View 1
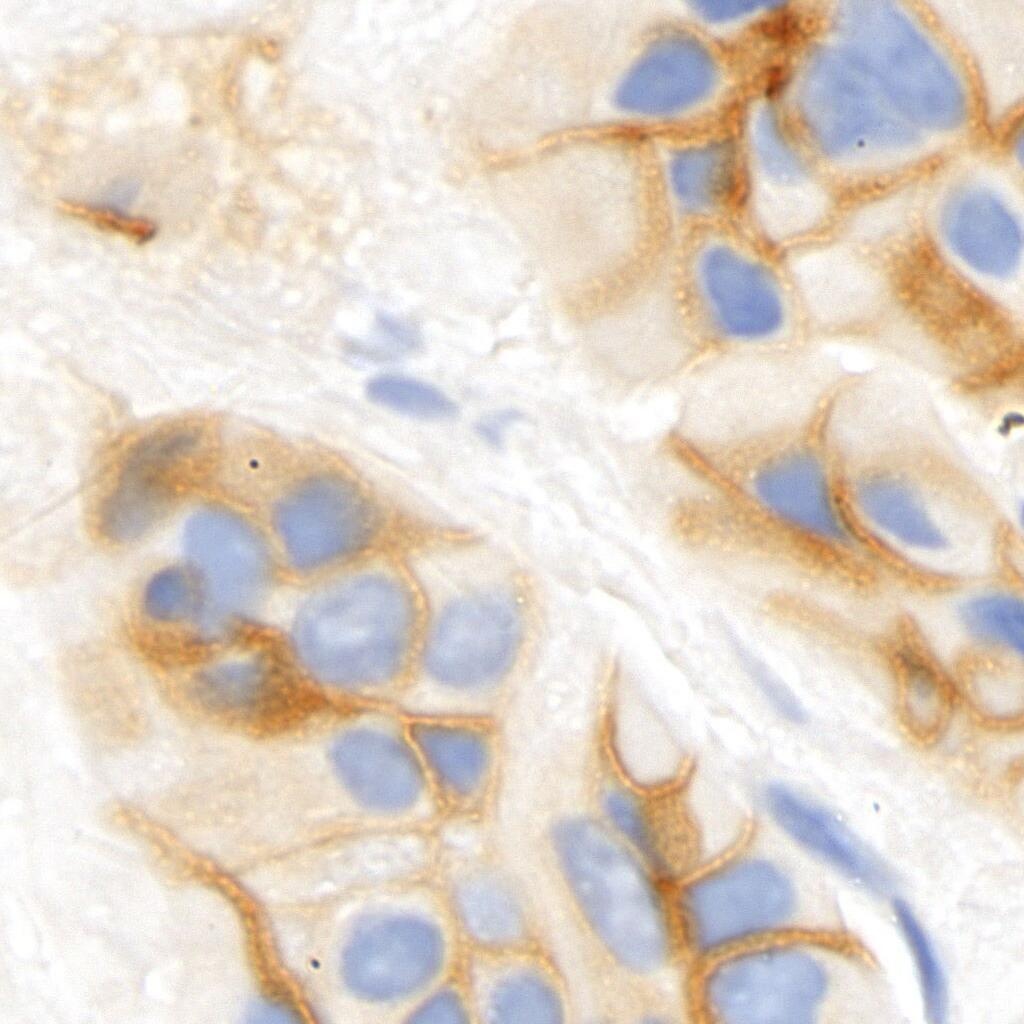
Immunostain for HER2 (ERBB2) on breast carcinoma, high-power view.
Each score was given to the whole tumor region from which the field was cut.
Region's HER2 IHC score: 2+
Interpretation: equivocal
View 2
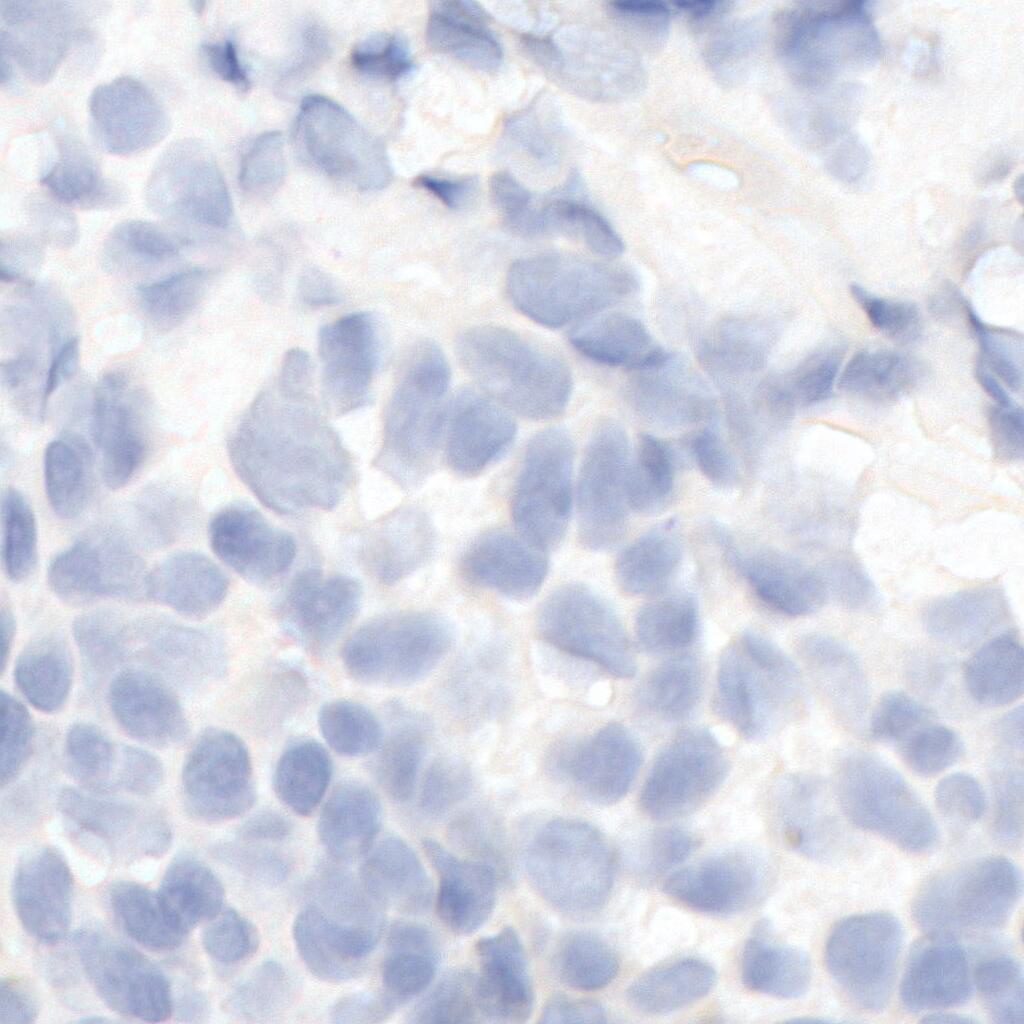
IHC score of the tumor region: 0
Interpretation: negative
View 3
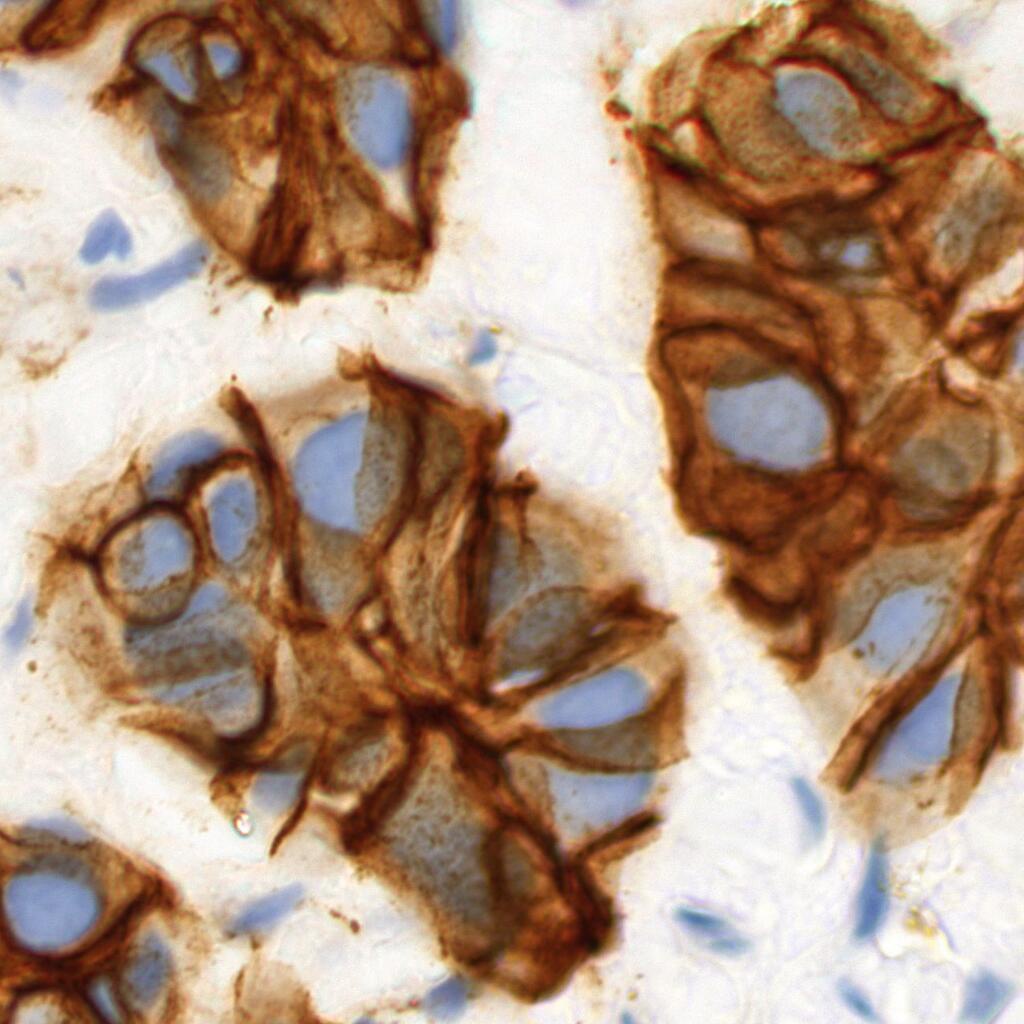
IHC score of the tumor region: 3+
Interpretation: positive
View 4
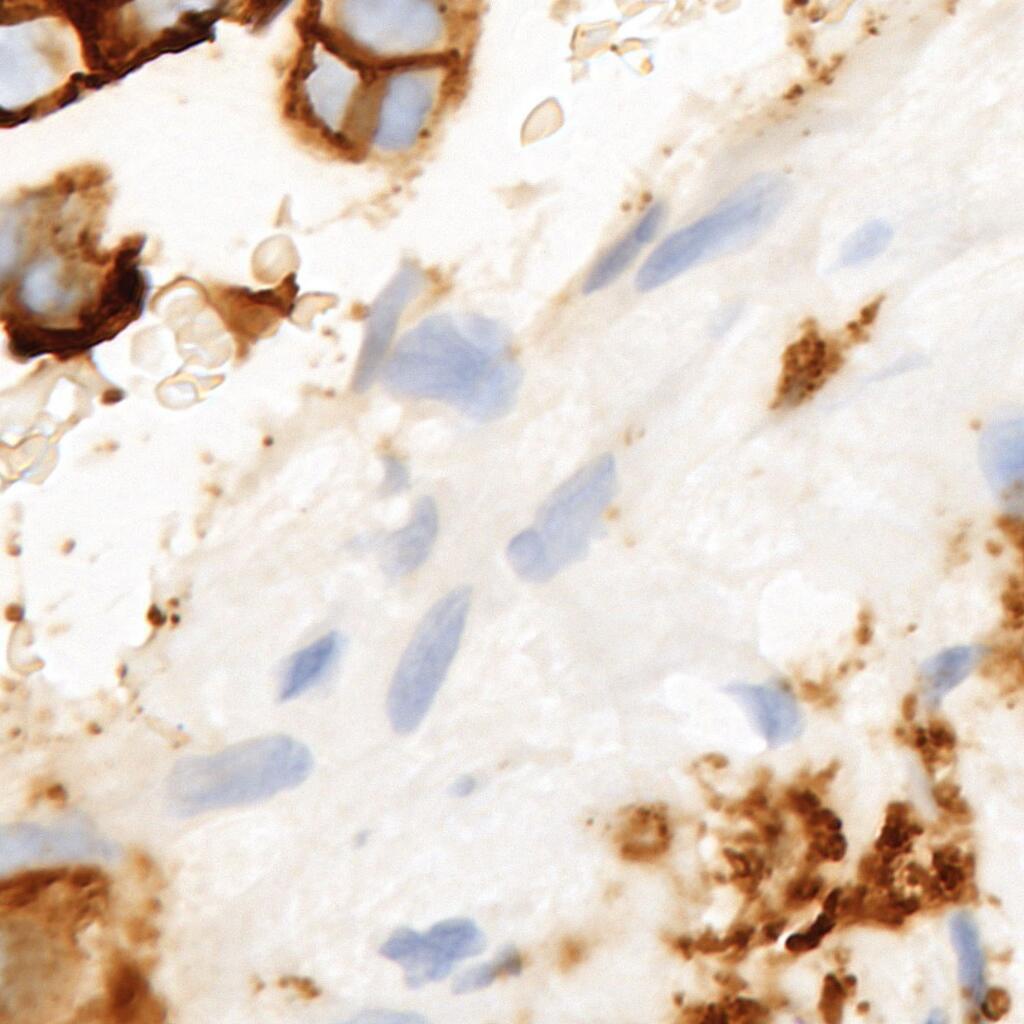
HER2 score of the region: 3+
Interpretation: positive